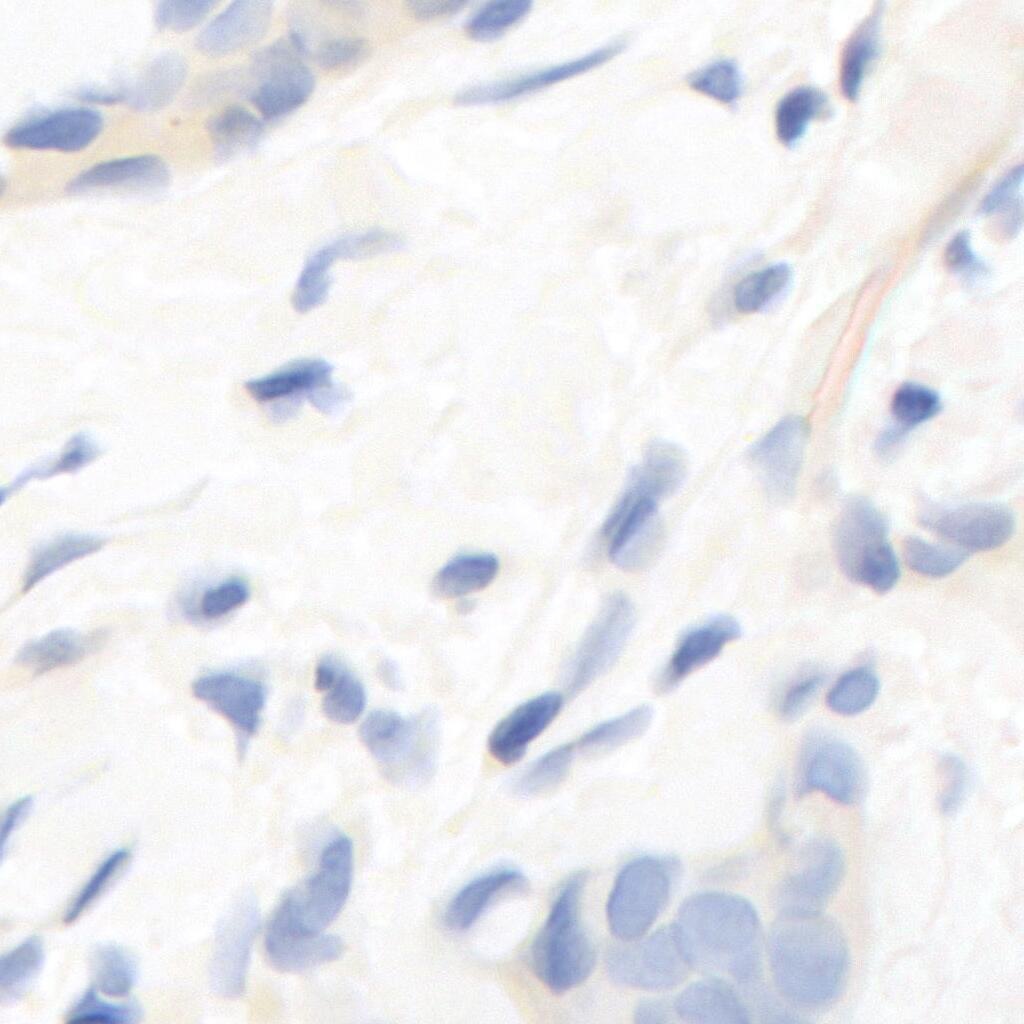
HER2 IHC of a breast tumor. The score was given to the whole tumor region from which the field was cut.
The region is negative for HER2 by immunohistochemistry (score 0). A patient's HER2 score is read over the whole tumor, not one field.